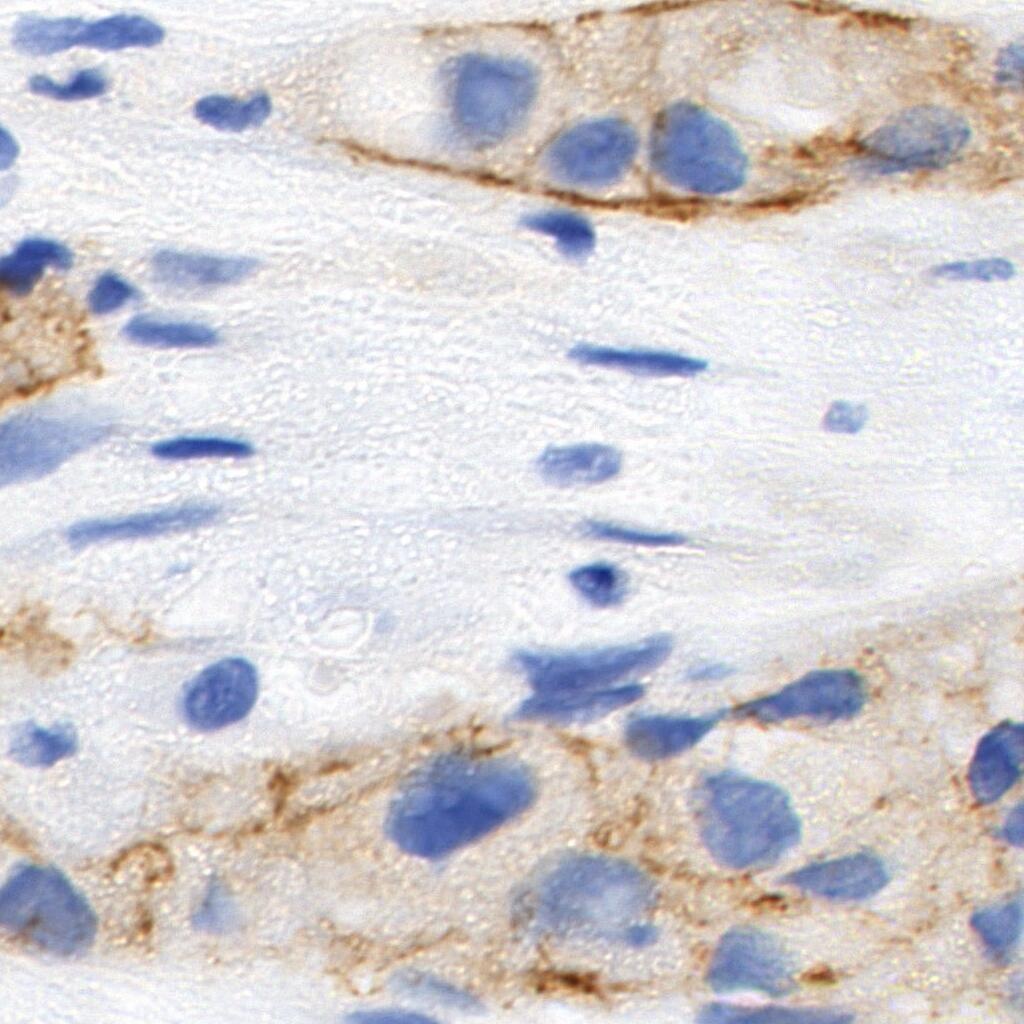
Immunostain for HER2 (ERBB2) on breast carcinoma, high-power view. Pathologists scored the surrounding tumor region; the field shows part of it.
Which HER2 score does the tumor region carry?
The region is equivocal for HER2 by immunohistochemistry (score 2+).